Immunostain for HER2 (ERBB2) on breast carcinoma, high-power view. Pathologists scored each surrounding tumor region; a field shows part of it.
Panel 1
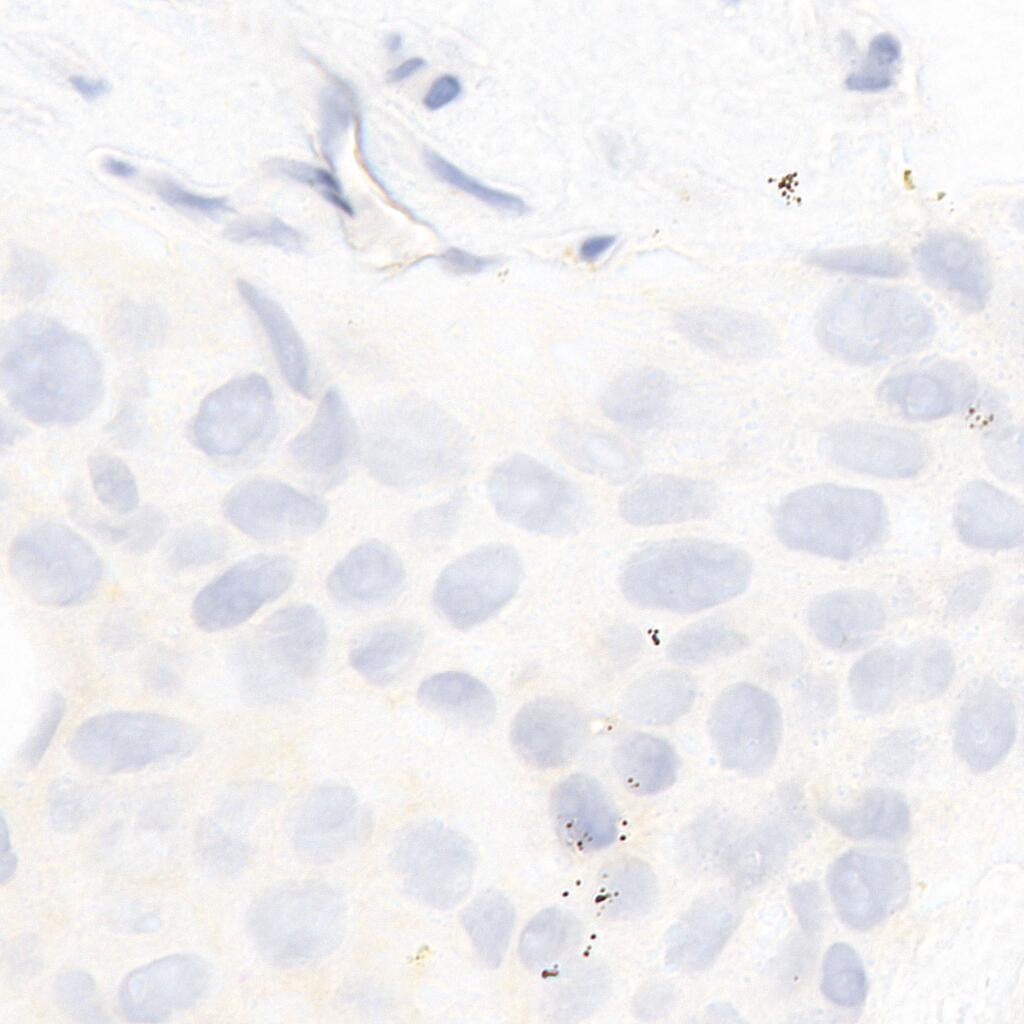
IHC score of the tumor region: 0 (negative).
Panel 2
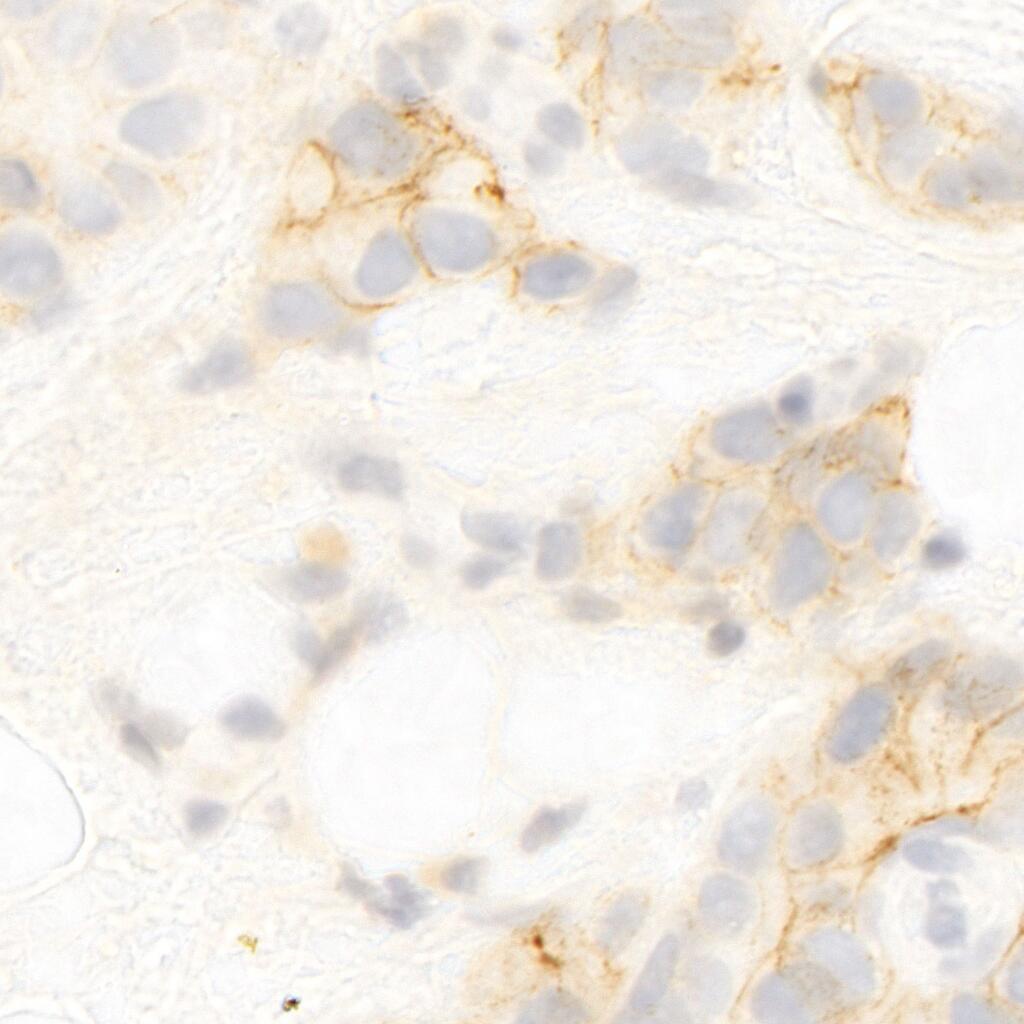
HER2 score of the region: 1+, negative. This score means faint or weak, incomplete membrane staining.